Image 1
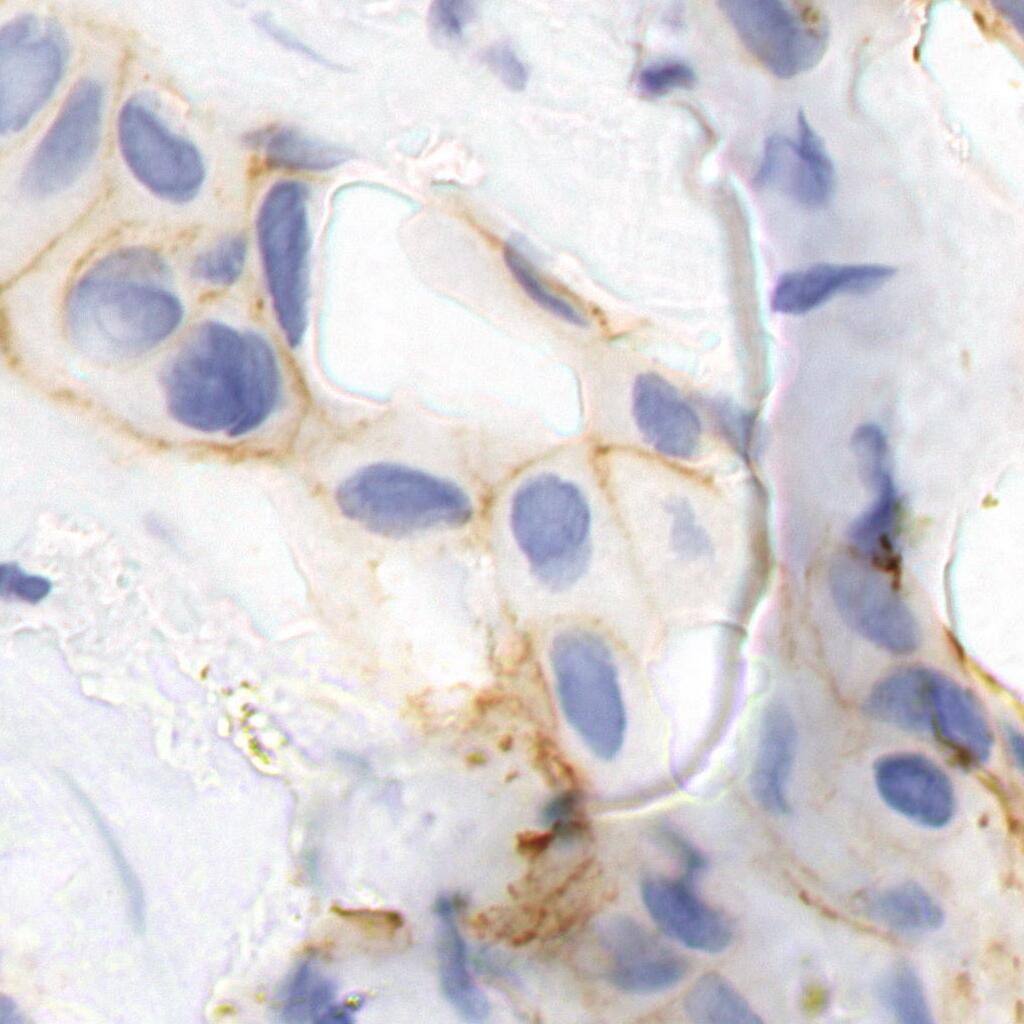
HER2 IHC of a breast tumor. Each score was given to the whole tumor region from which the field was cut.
HER2 score of the region: 1+
Interpretation: negative
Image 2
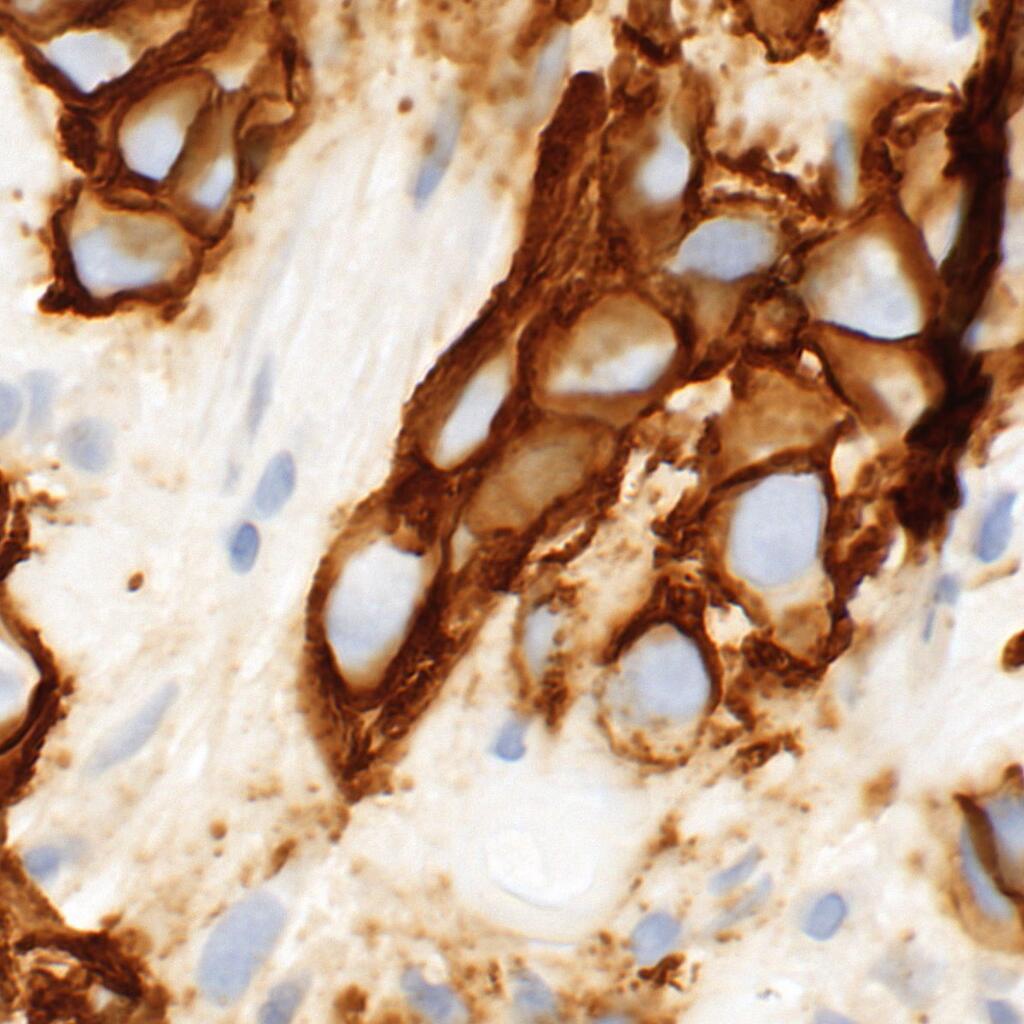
IHC score of the tumor region: 3+
Interpretation: positive